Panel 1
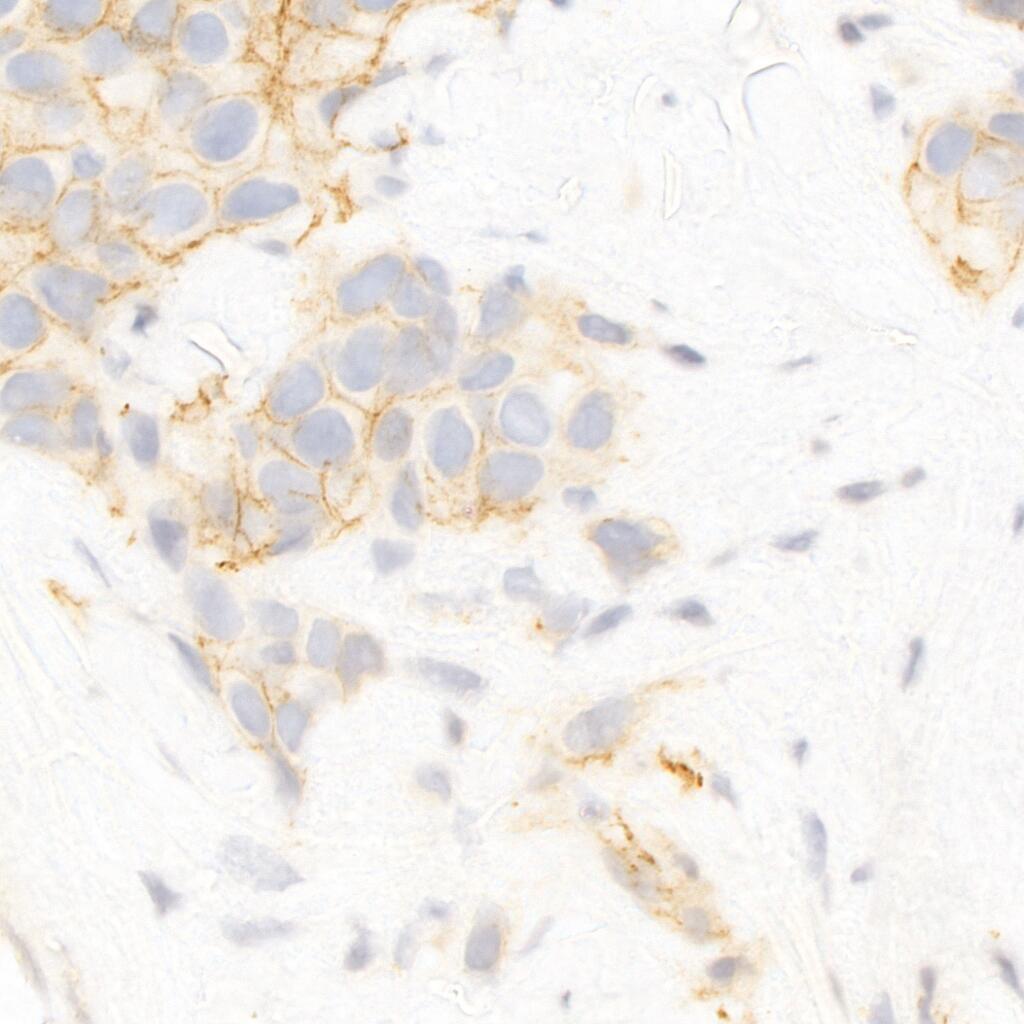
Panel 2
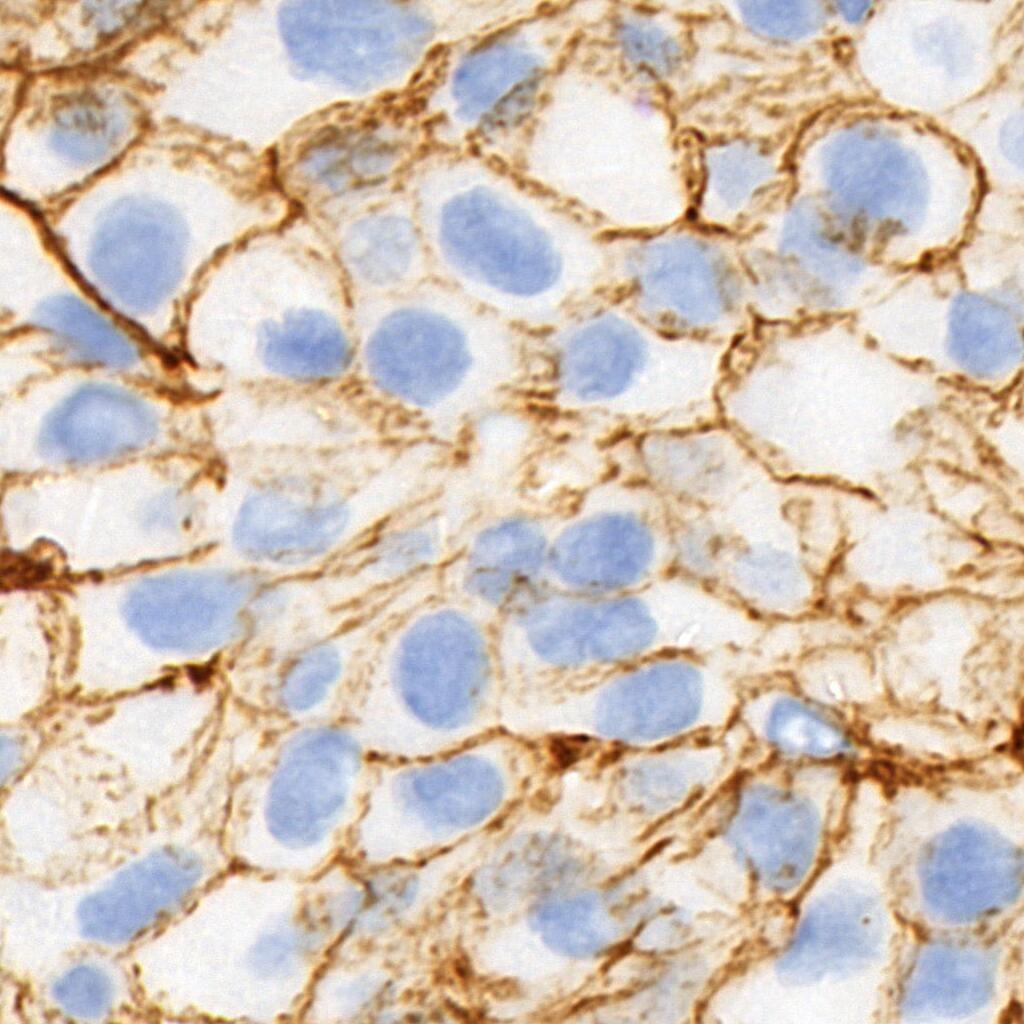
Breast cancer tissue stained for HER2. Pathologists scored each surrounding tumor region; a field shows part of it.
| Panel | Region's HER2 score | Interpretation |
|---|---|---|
| 1 | 1+ | negative |
| 2 | 2+ | equivocal |